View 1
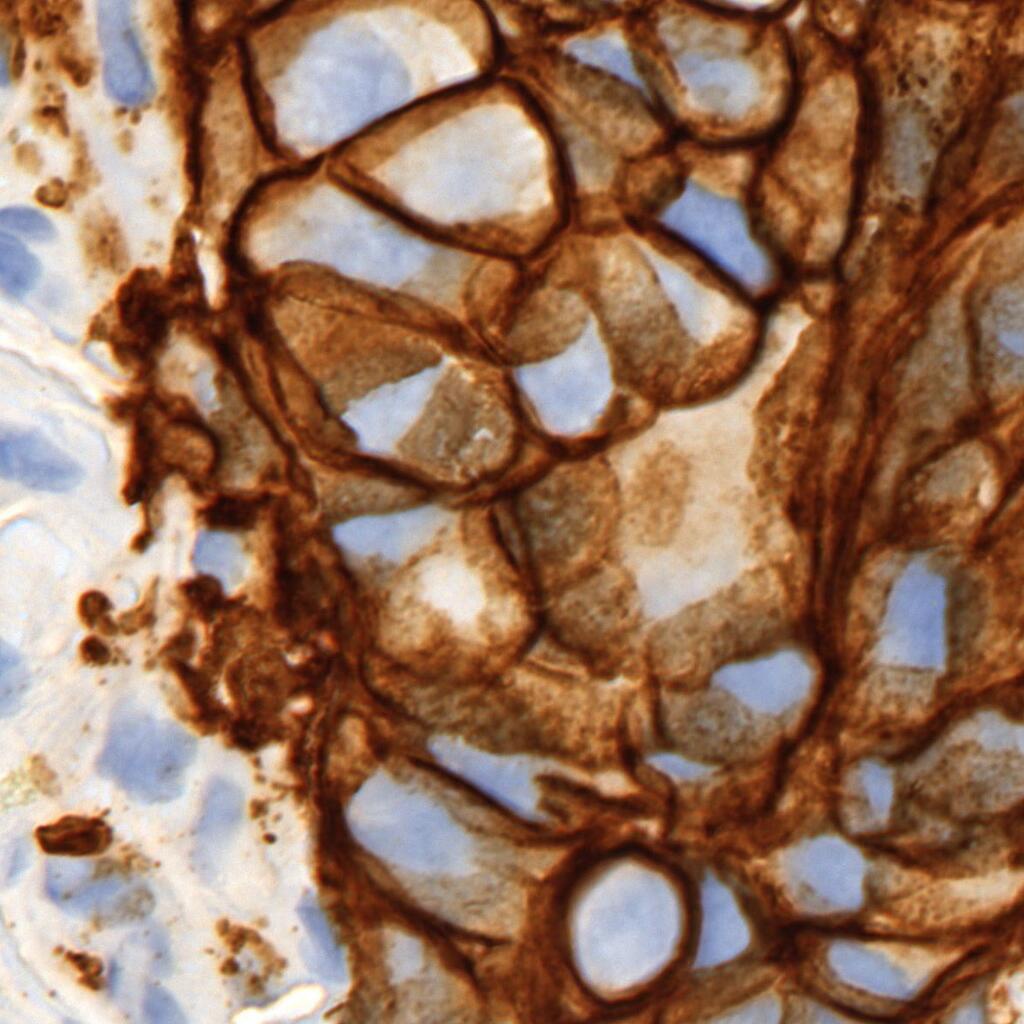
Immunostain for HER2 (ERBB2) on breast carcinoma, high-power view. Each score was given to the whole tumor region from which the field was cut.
HER2 score of the region: 3+ (positive).
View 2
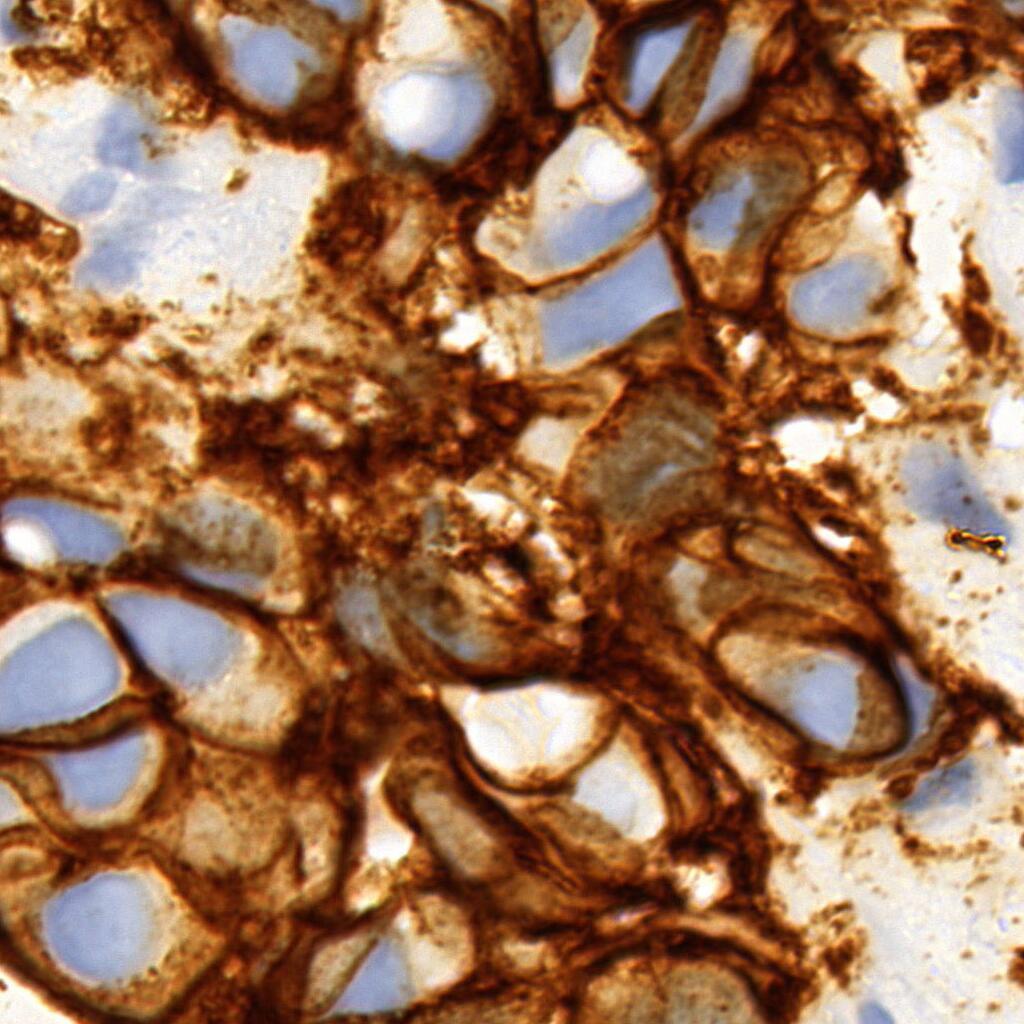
The region is positive for HER2 by immunohistochemistry (score 3+).